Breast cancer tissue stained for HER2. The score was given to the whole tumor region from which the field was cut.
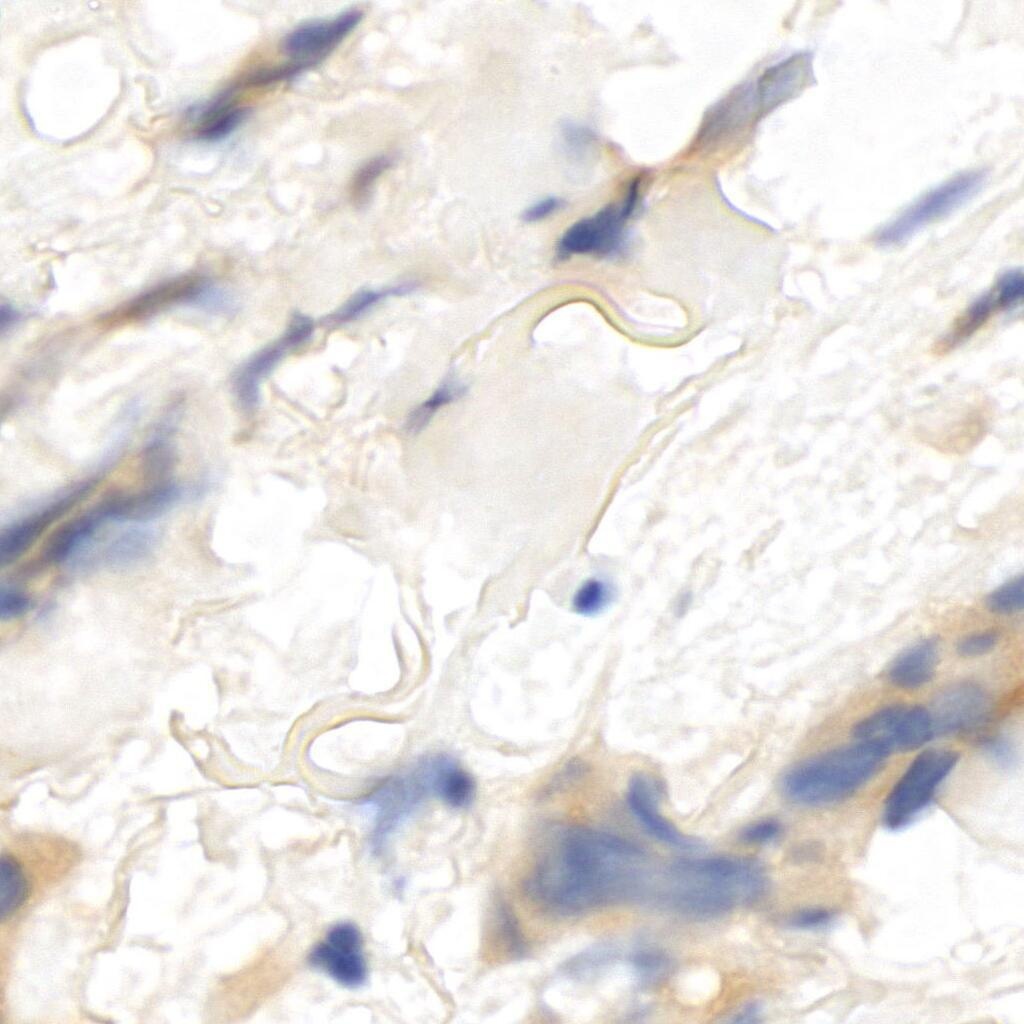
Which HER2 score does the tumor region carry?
IHC score of the tumor region: 0 (negative).